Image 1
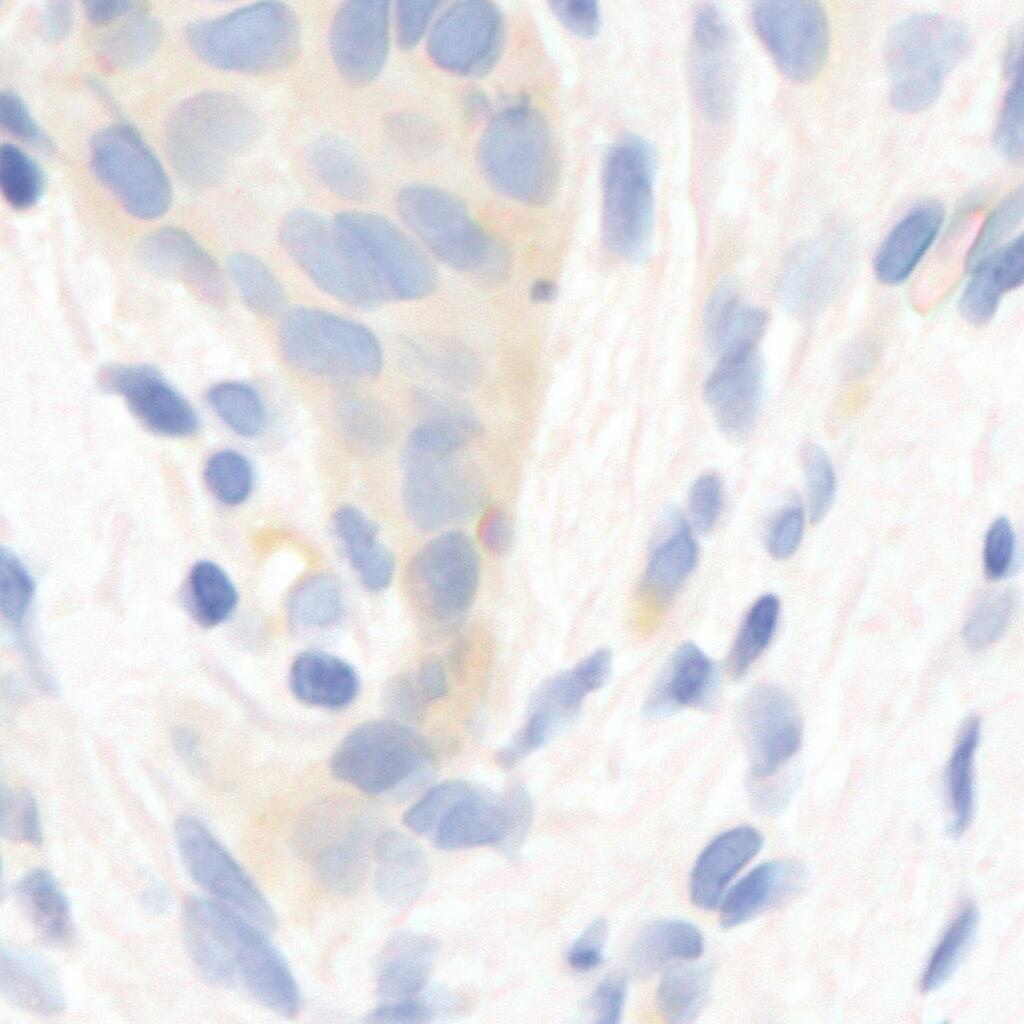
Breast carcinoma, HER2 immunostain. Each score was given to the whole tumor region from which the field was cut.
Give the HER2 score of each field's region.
The region scores 0, which is negative.
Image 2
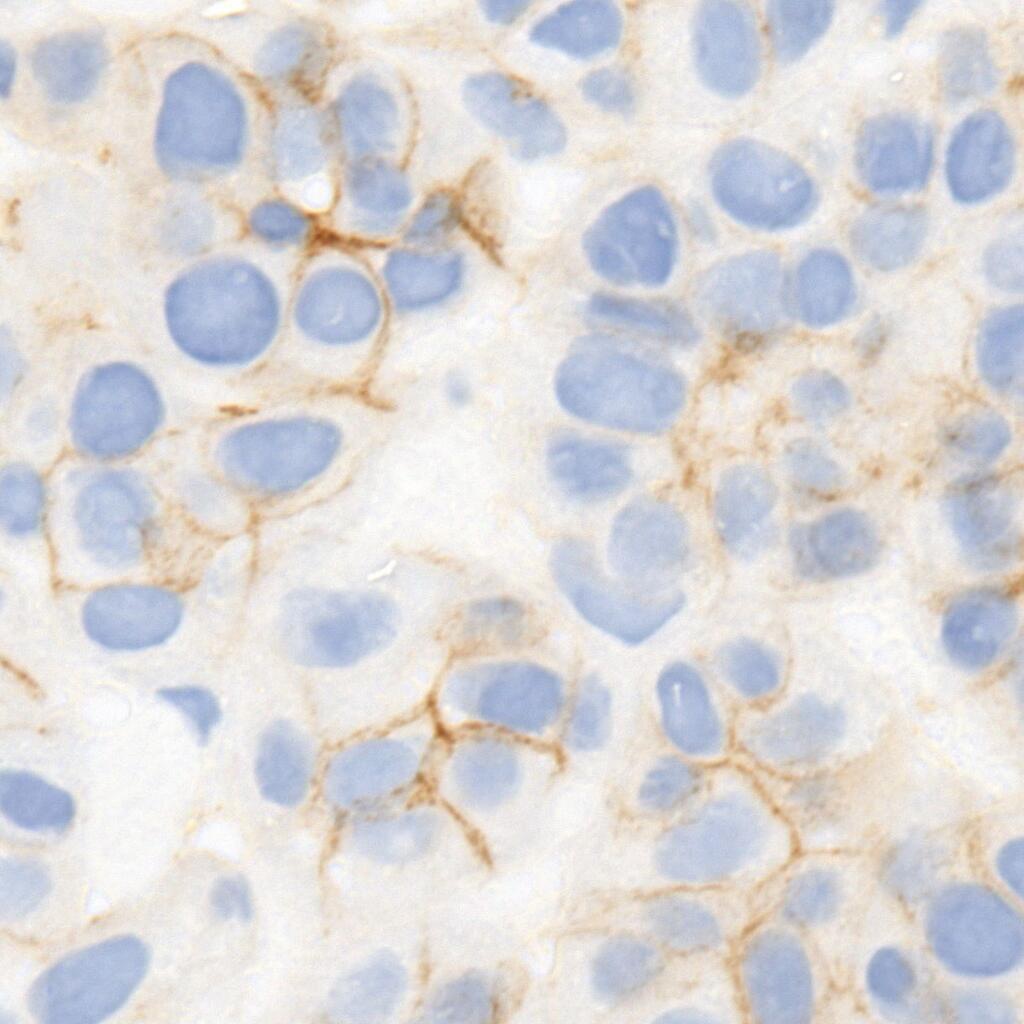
The region is negative for HER2 by immunohistochemistry (score 1+).
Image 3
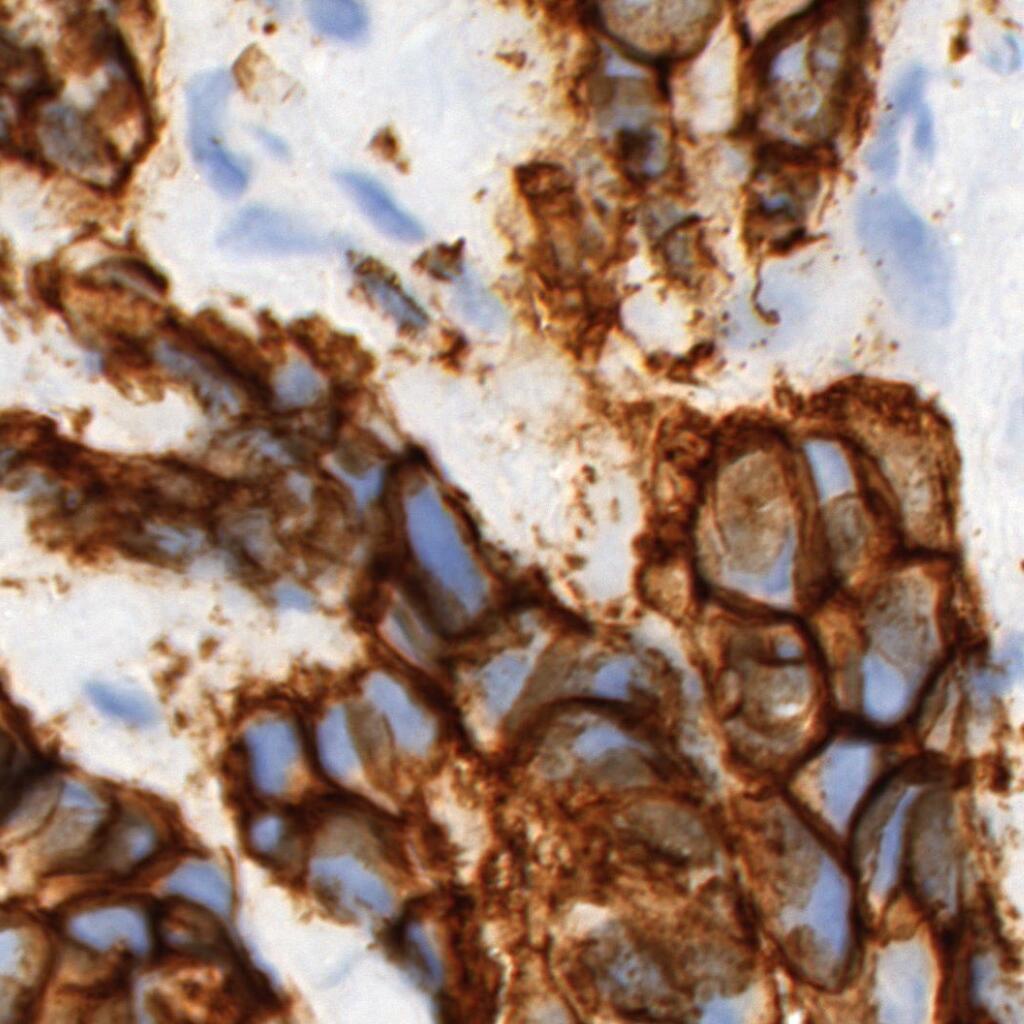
IHC score of the tumor region: 3+, positive. This score means intense, complete circumferential membrane staining in over 10% of tumor cells.
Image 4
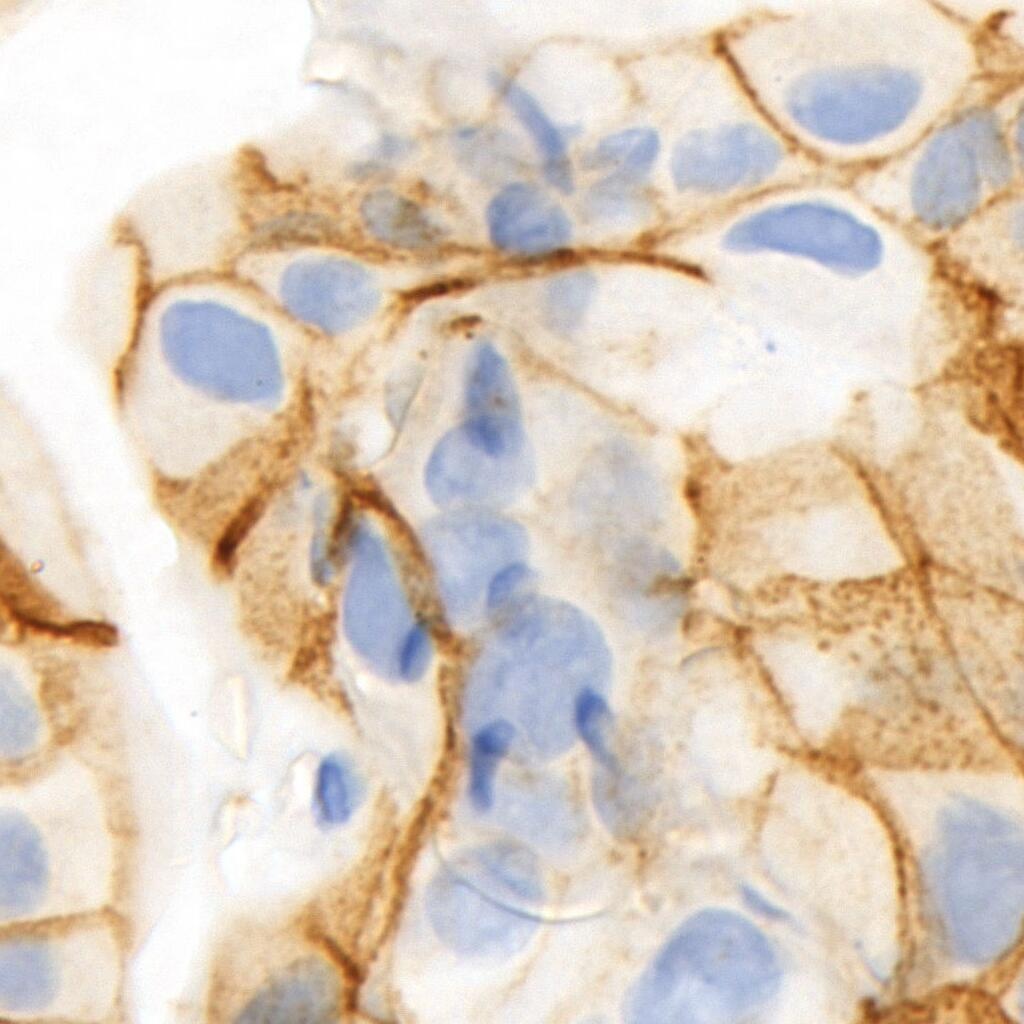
Region's HER2 IHC score: 2+, equivocal.